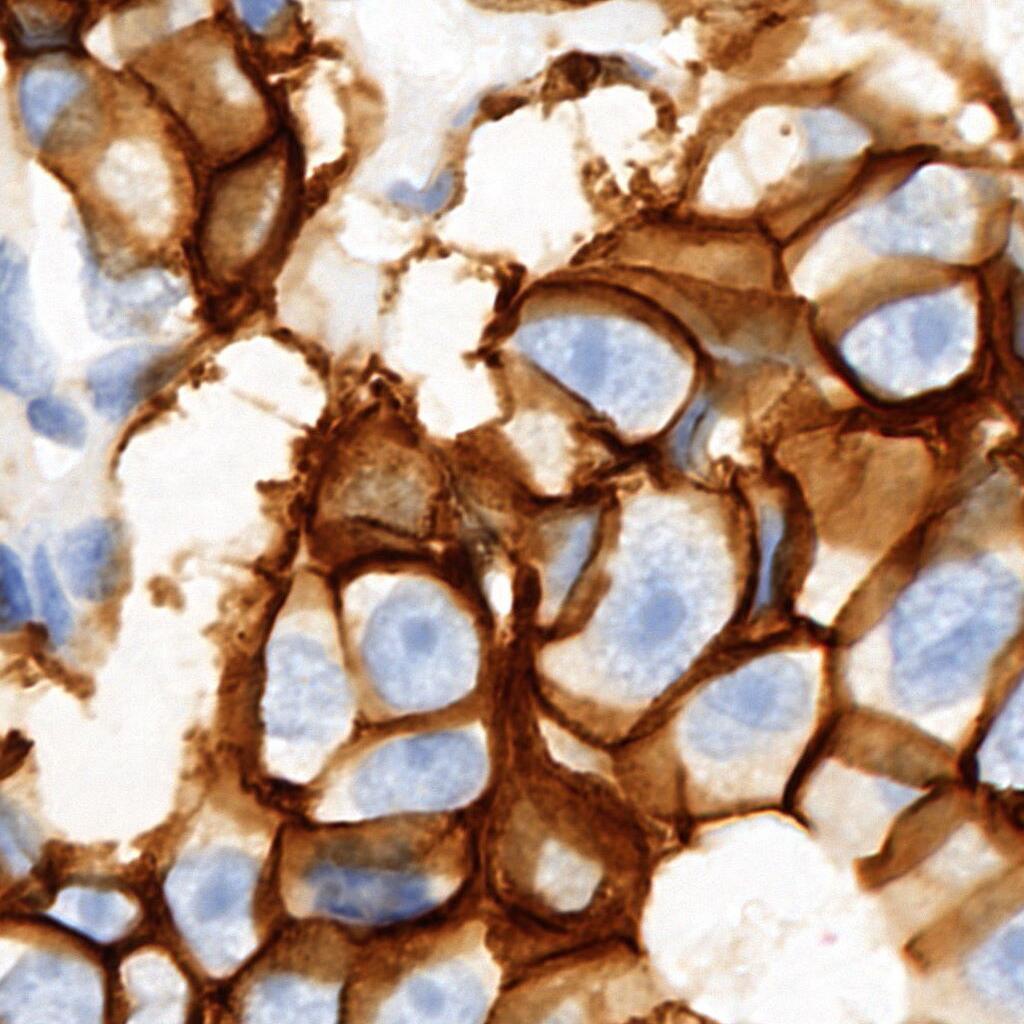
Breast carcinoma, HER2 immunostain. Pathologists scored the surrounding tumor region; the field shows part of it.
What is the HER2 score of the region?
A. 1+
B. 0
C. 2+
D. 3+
D. 3+